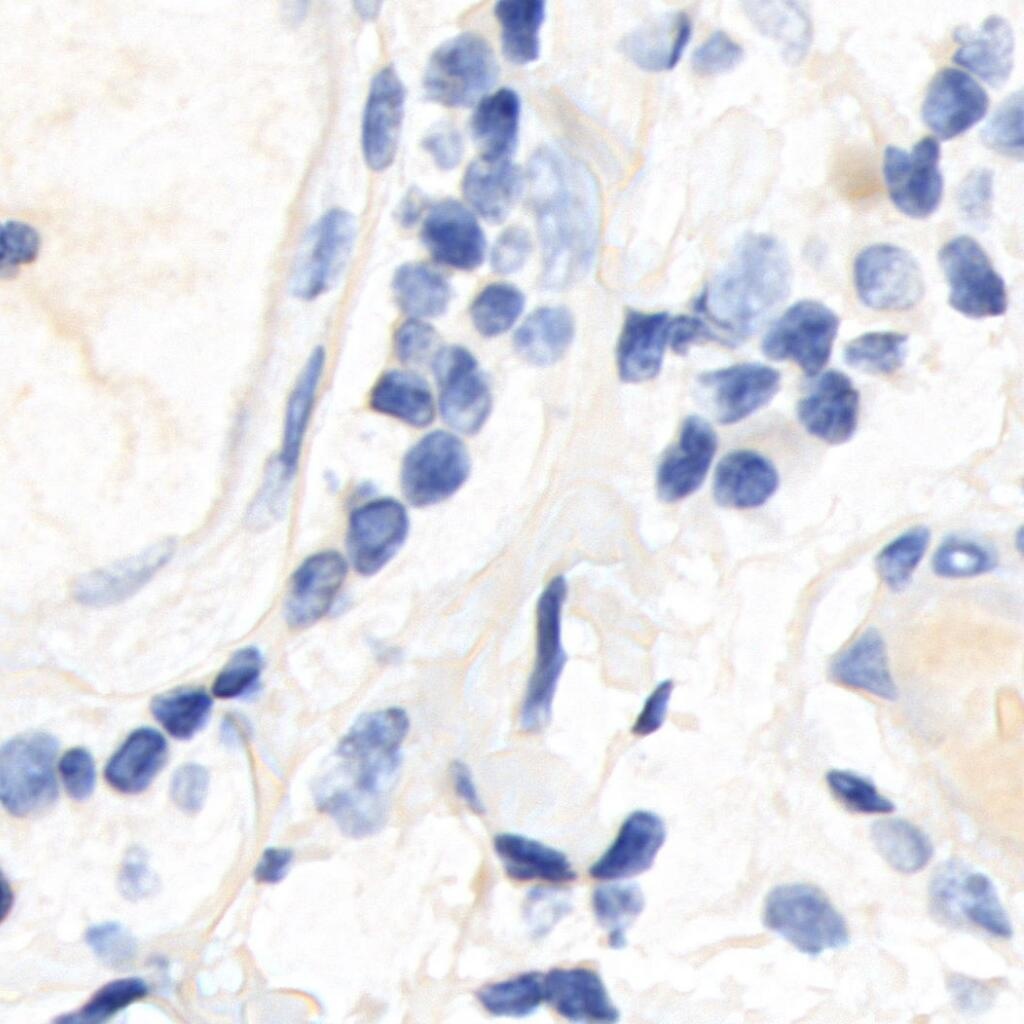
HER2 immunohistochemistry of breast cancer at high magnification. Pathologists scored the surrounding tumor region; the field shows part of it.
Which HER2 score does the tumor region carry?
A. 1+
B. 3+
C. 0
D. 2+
C. 0